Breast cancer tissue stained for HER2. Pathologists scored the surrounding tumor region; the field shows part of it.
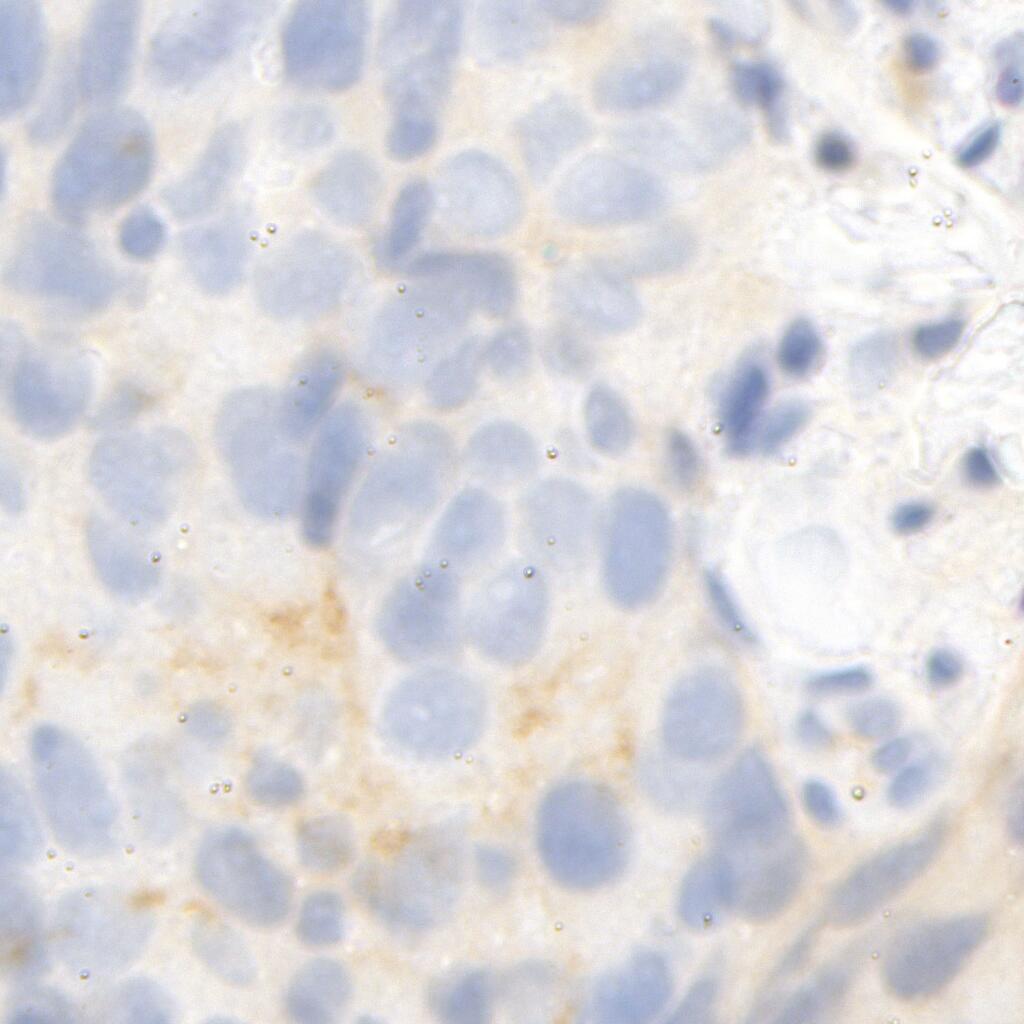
HER2 score of the region: 0 (negative).